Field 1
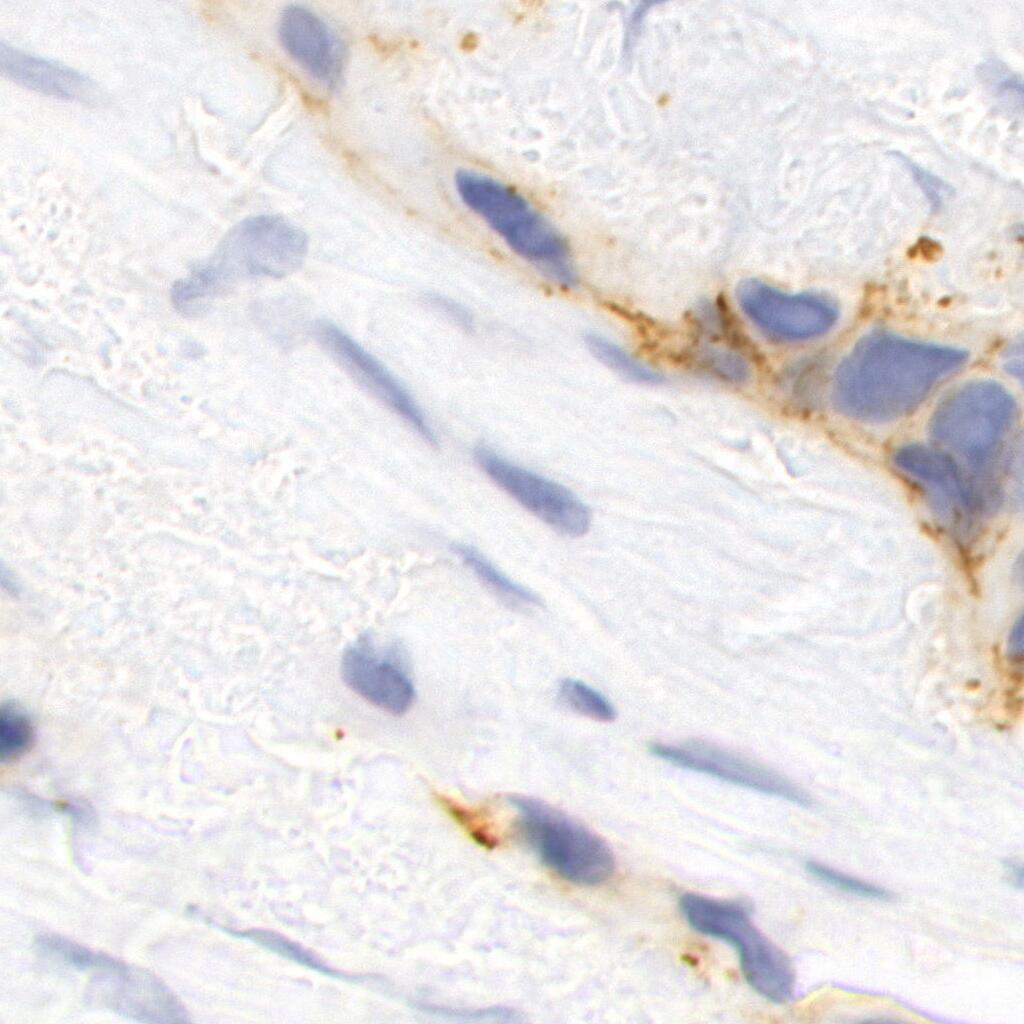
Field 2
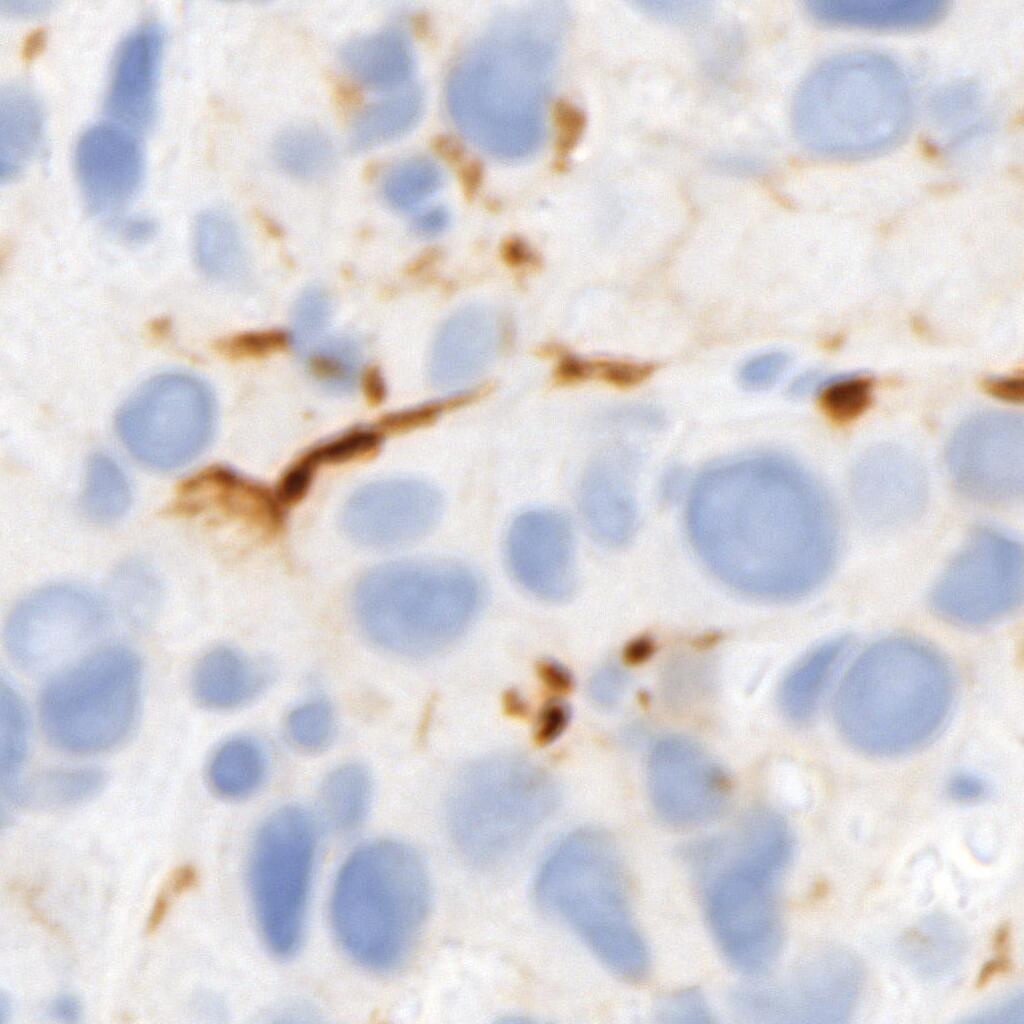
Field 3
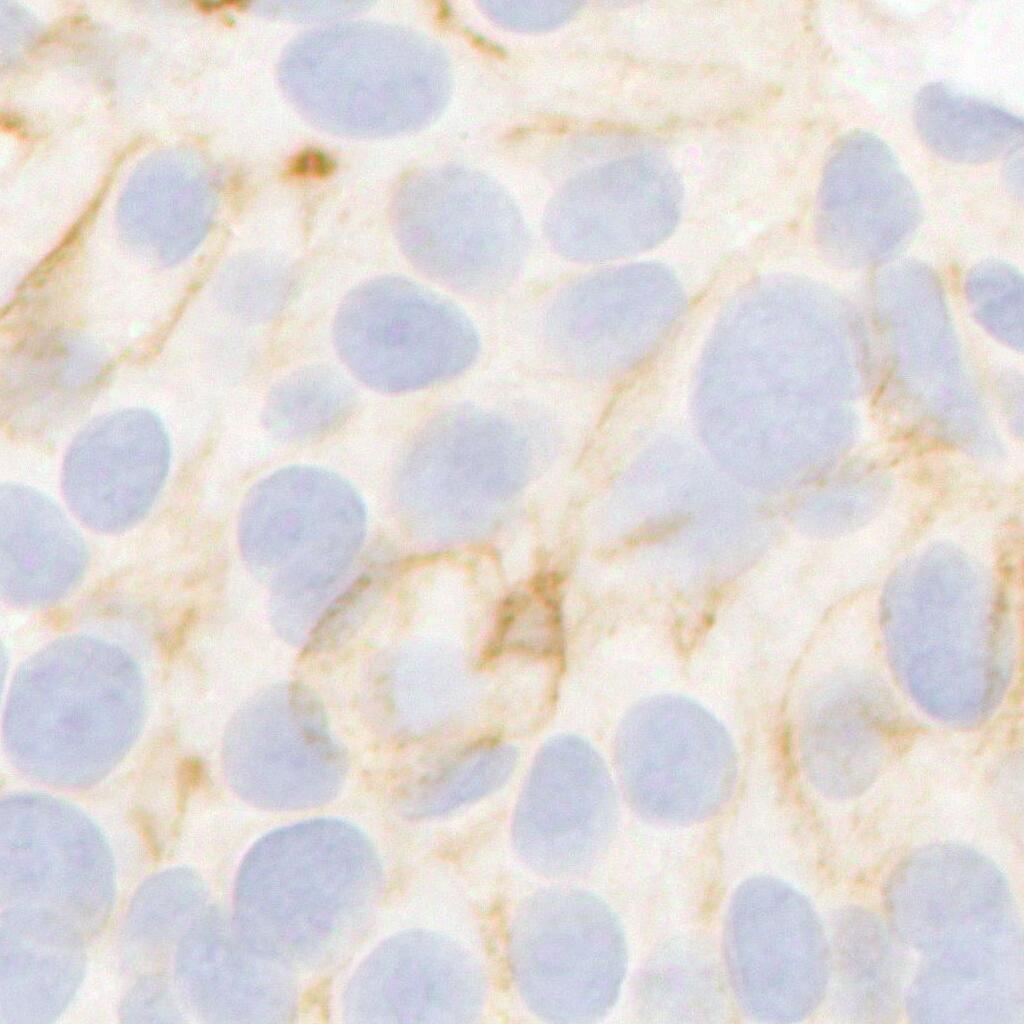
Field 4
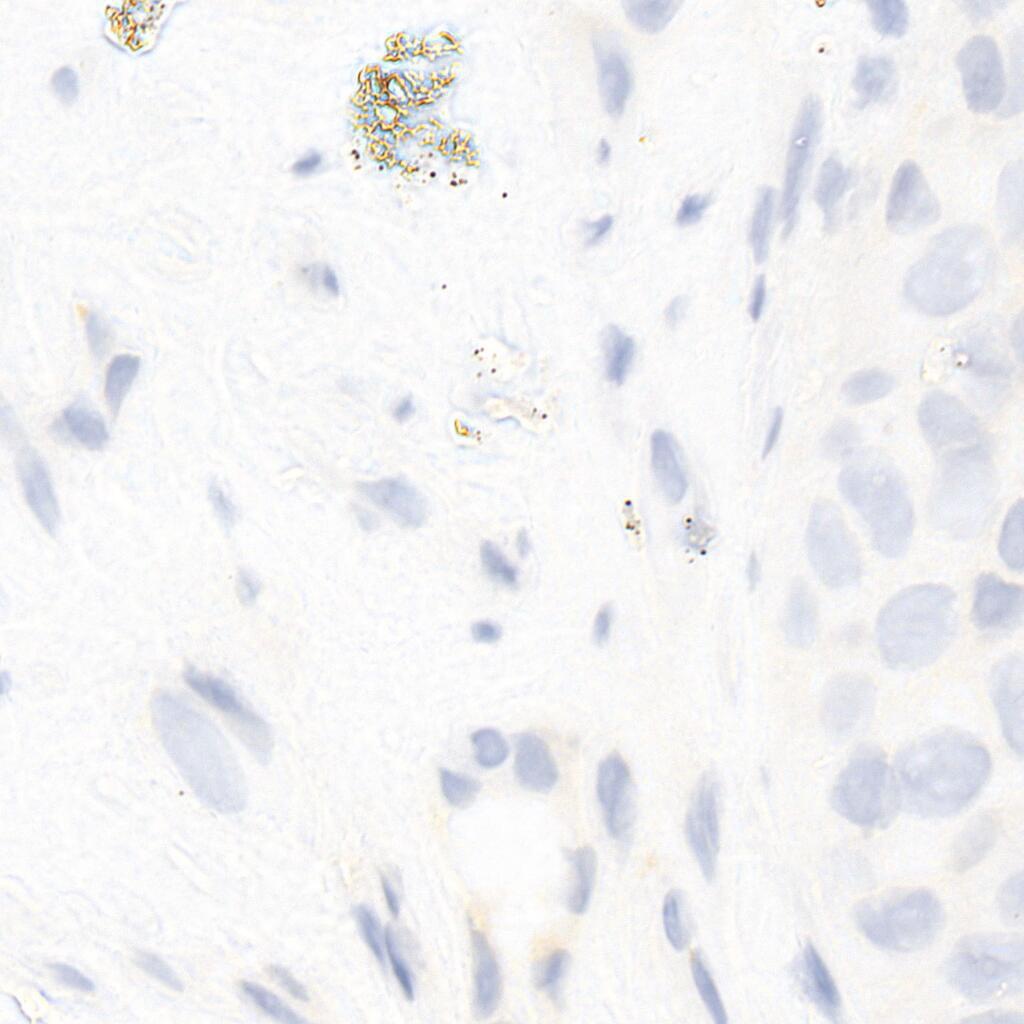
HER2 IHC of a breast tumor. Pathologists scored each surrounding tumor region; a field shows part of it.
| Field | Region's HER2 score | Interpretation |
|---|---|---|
| 1 | 1+ | negative |
| 2 | 1+ | negative |
| 3 | 1+ | negative |
| 4 | 0 | negative |